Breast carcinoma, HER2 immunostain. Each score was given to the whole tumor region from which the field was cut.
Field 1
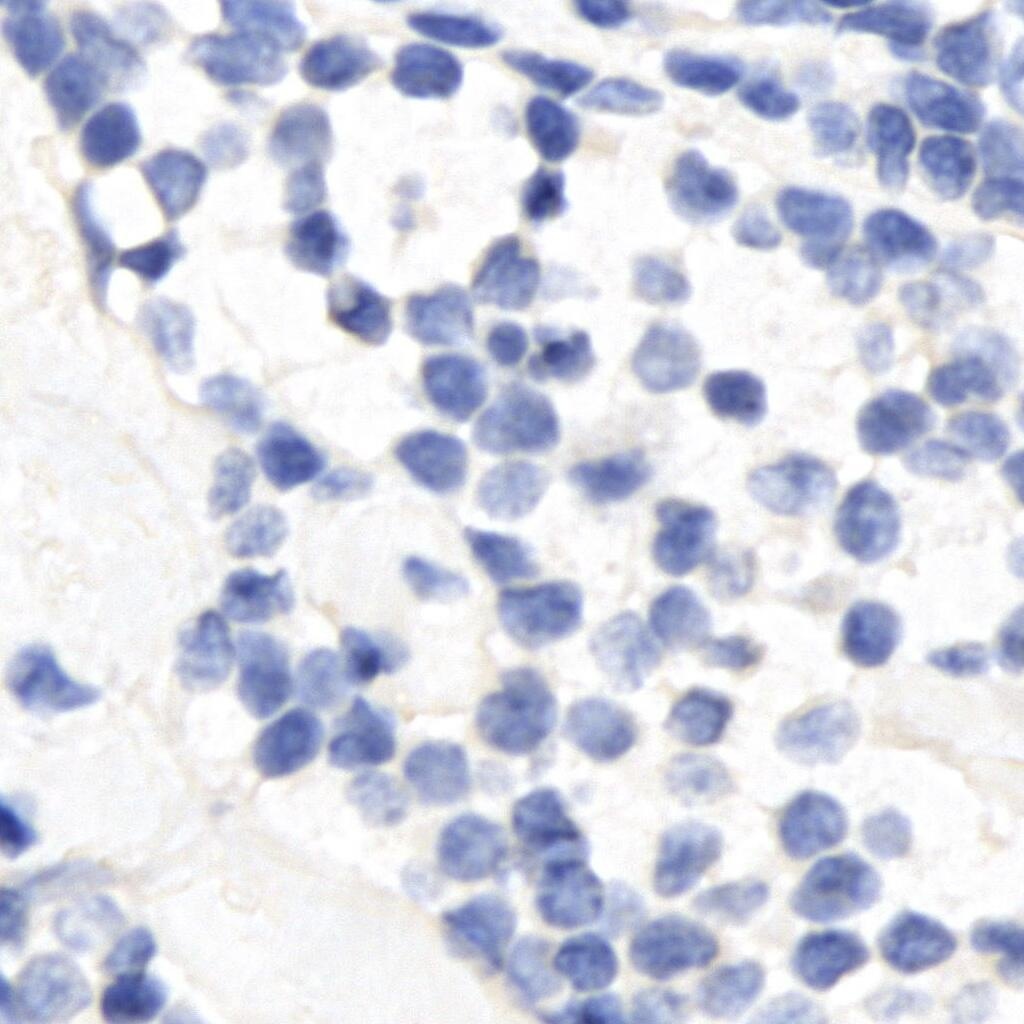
{"region_her2_score": "0", "interpretation": "negative"}
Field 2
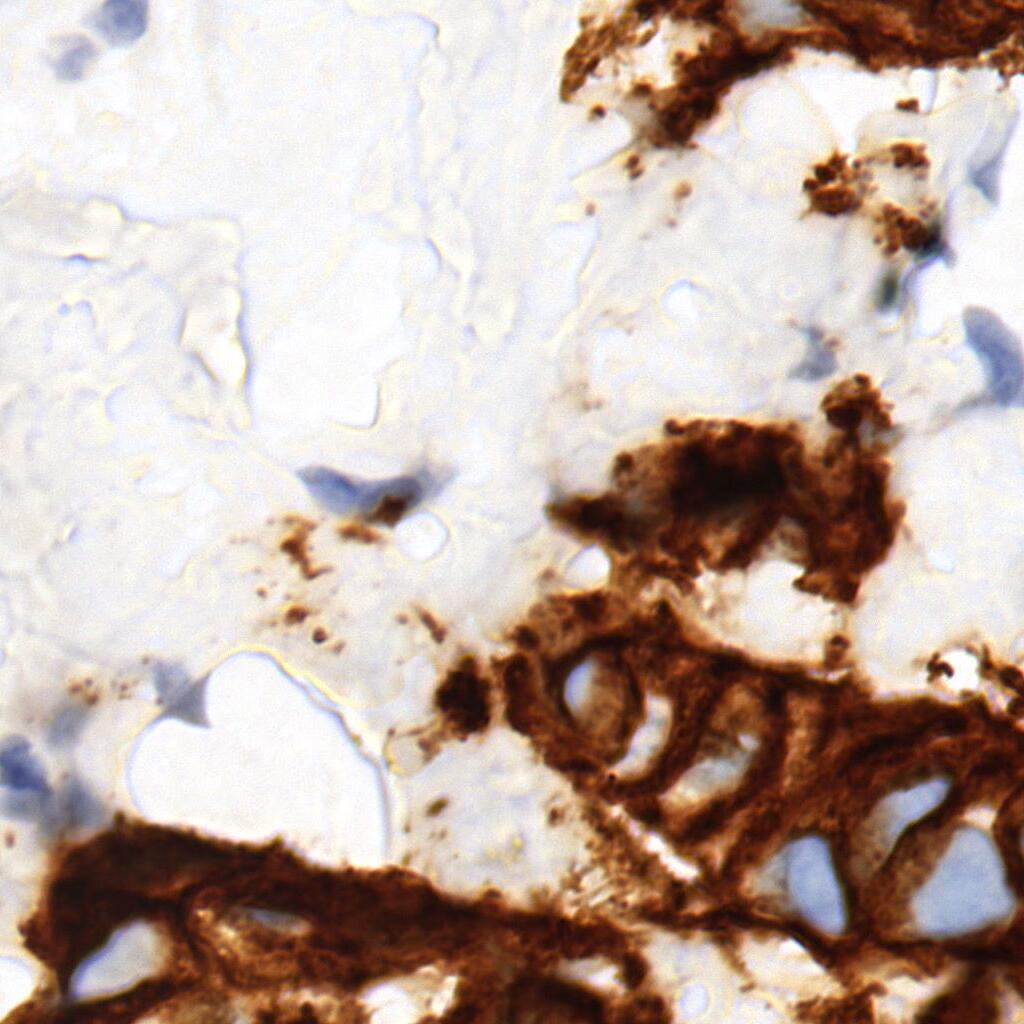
{"region_her2_ihc_score": "3+", "interpretation": "positive"}
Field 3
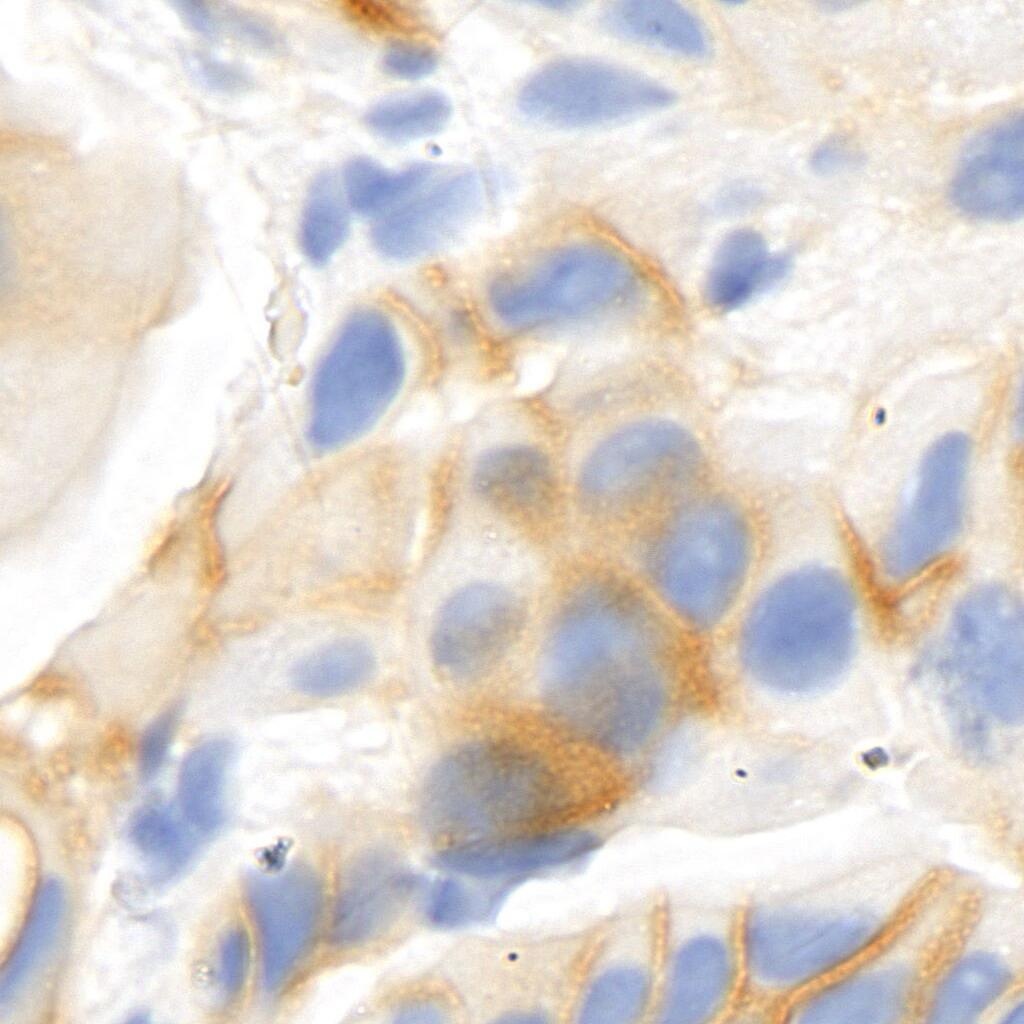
{"region_her2_score": "2+", "interpretation": "equivocal"}
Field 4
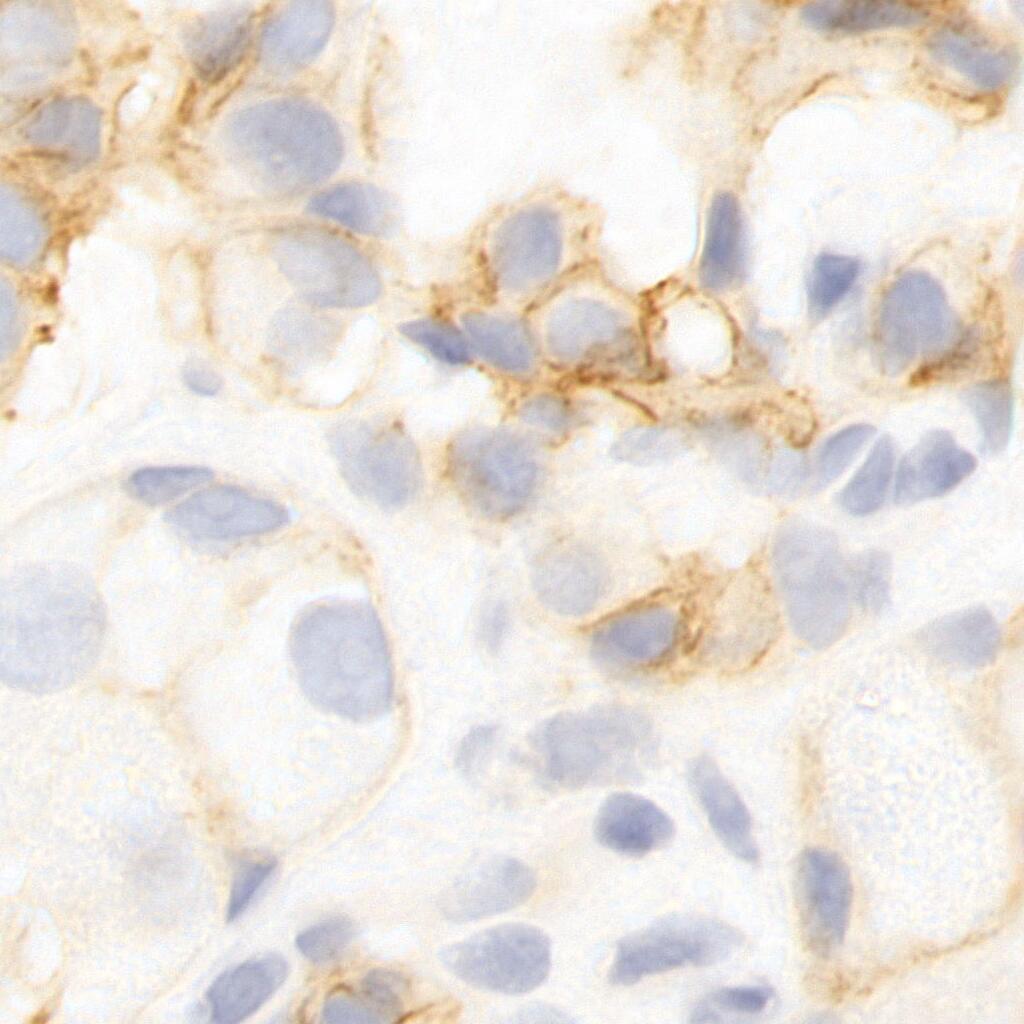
{"region_her2_ihc_score": "1+", "interpretation": "negative"}